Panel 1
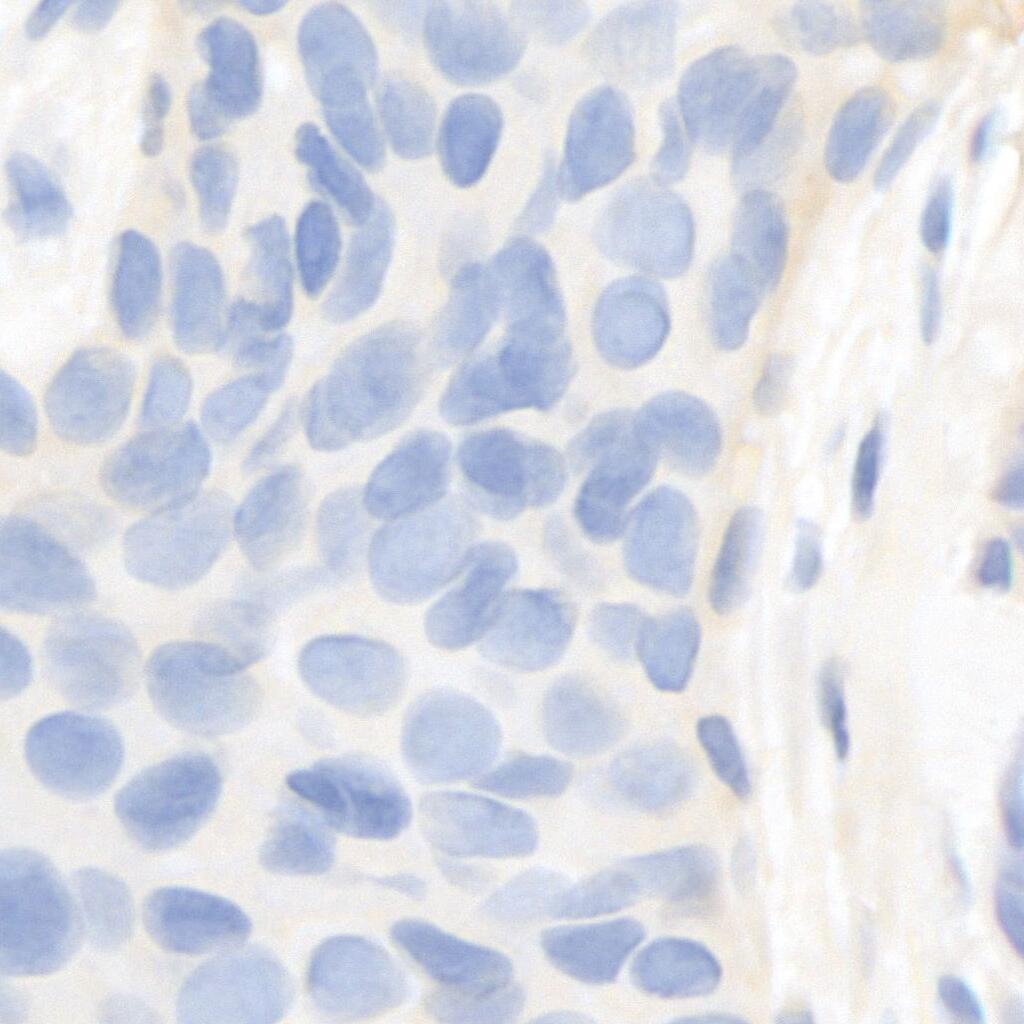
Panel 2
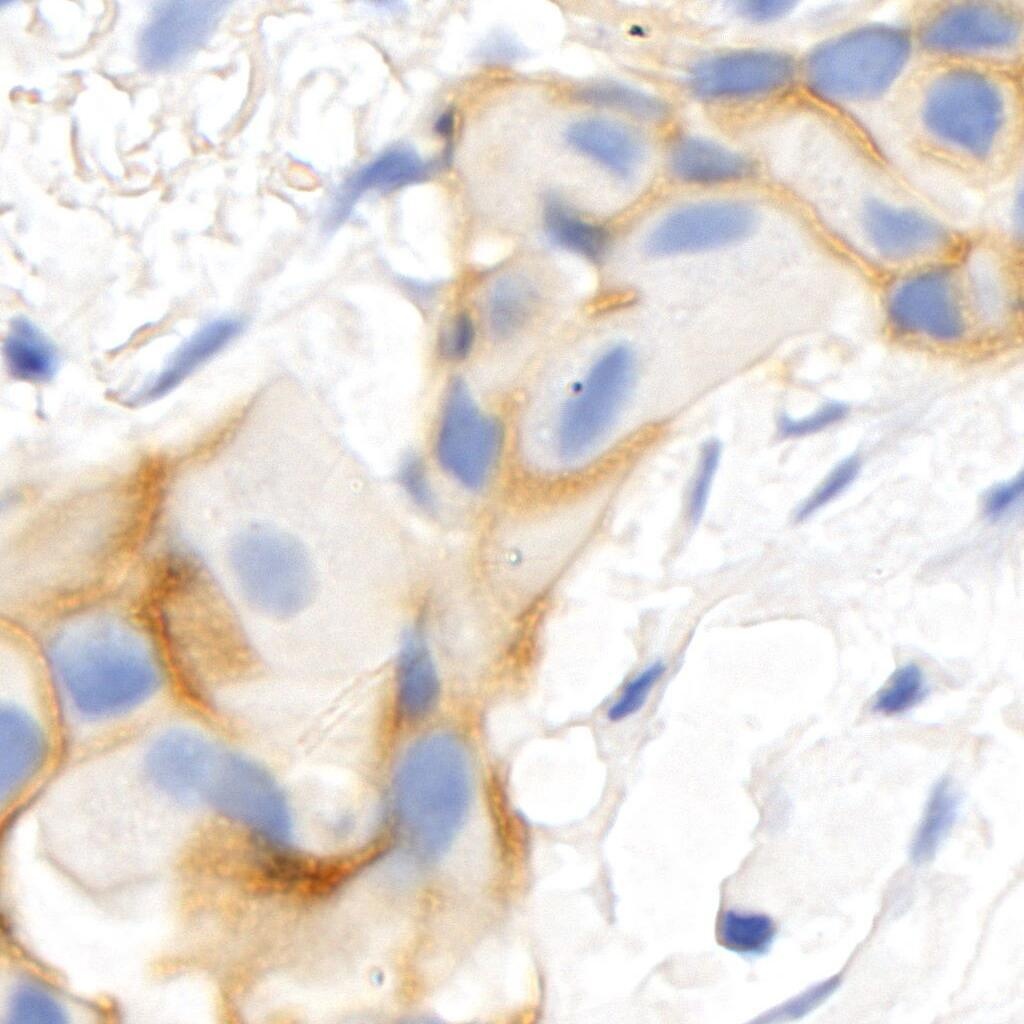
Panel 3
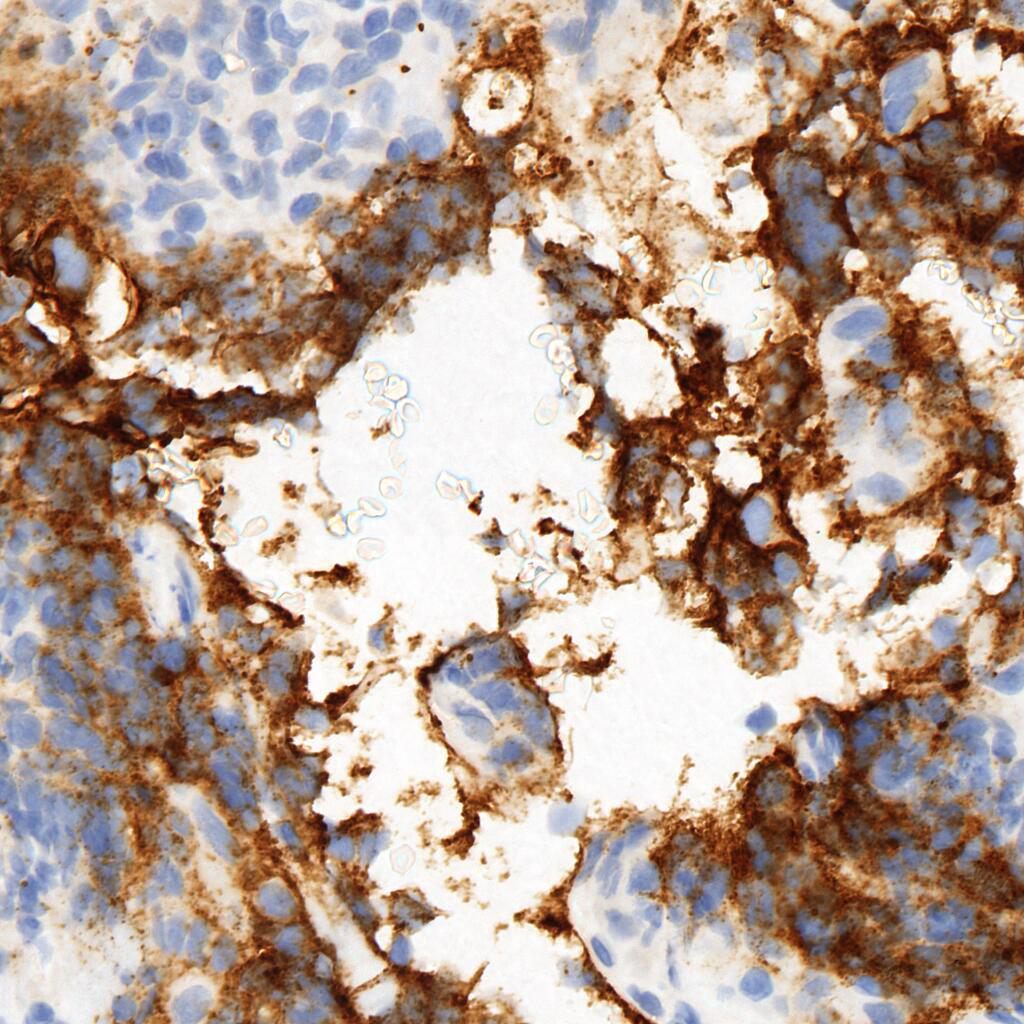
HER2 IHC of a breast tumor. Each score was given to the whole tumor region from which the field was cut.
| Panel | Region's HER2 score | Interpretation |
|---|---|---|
| 1 | 0 | negative |
| 2 | 2+ | equivocal |
| 3 | 3+ | positive |